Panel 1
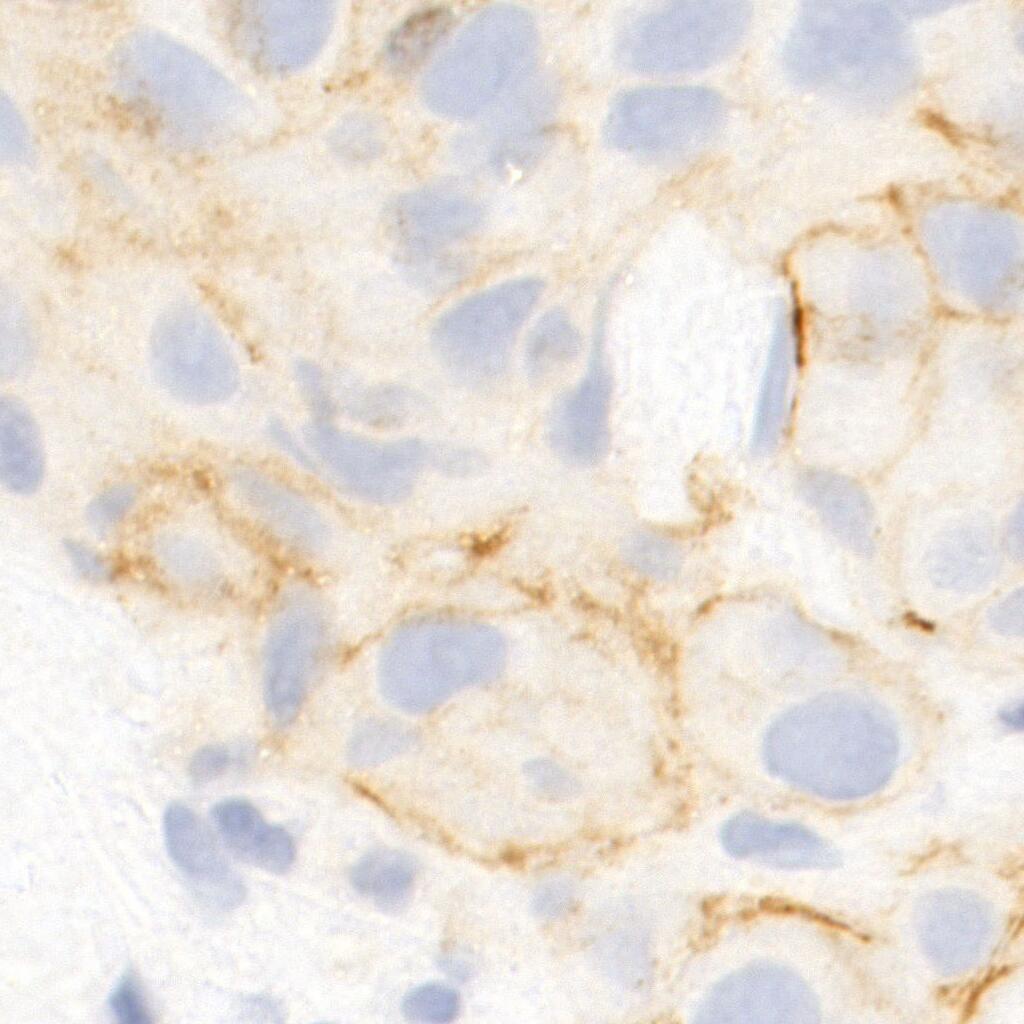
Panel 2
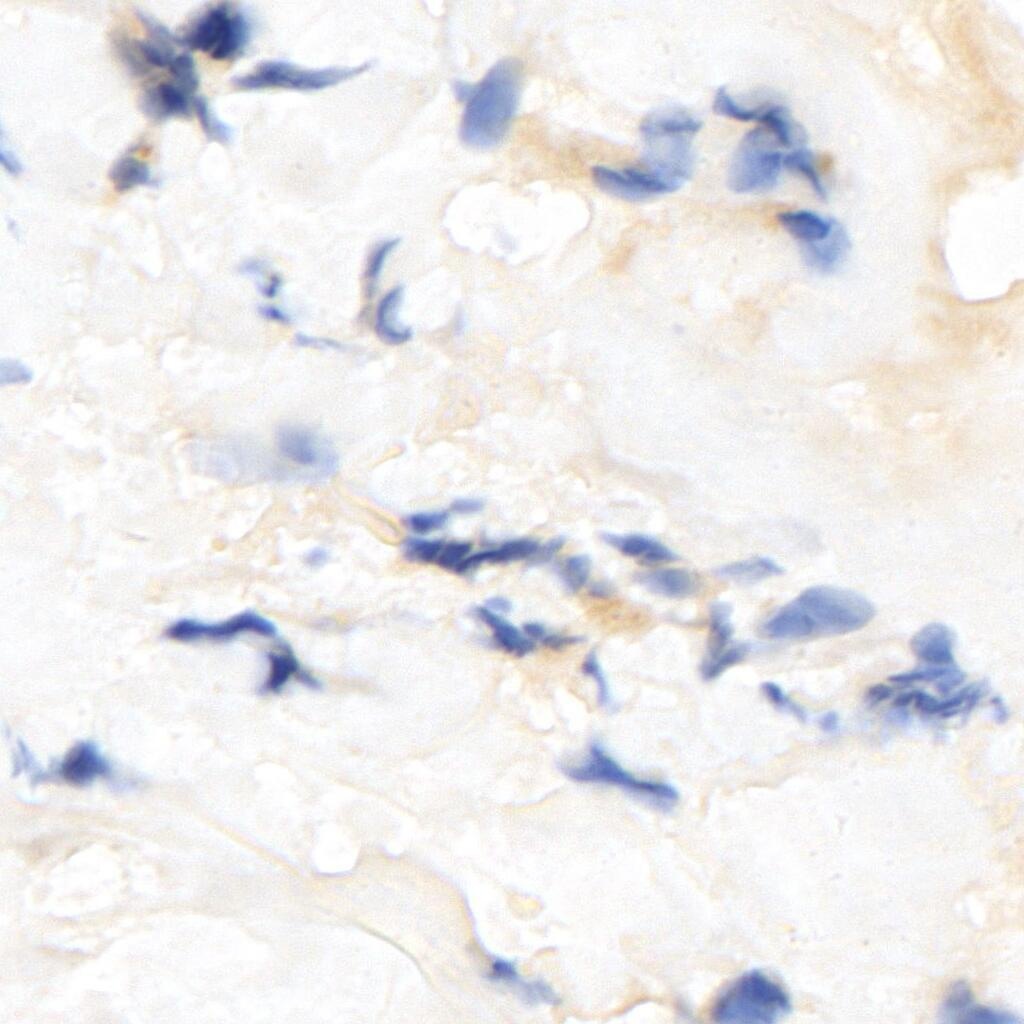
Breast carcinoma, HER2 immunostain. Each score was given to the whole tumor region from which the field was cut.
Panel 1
The region scores 1+, which is negative.
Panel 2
Region's HER2 IHC score: 0 (negative).